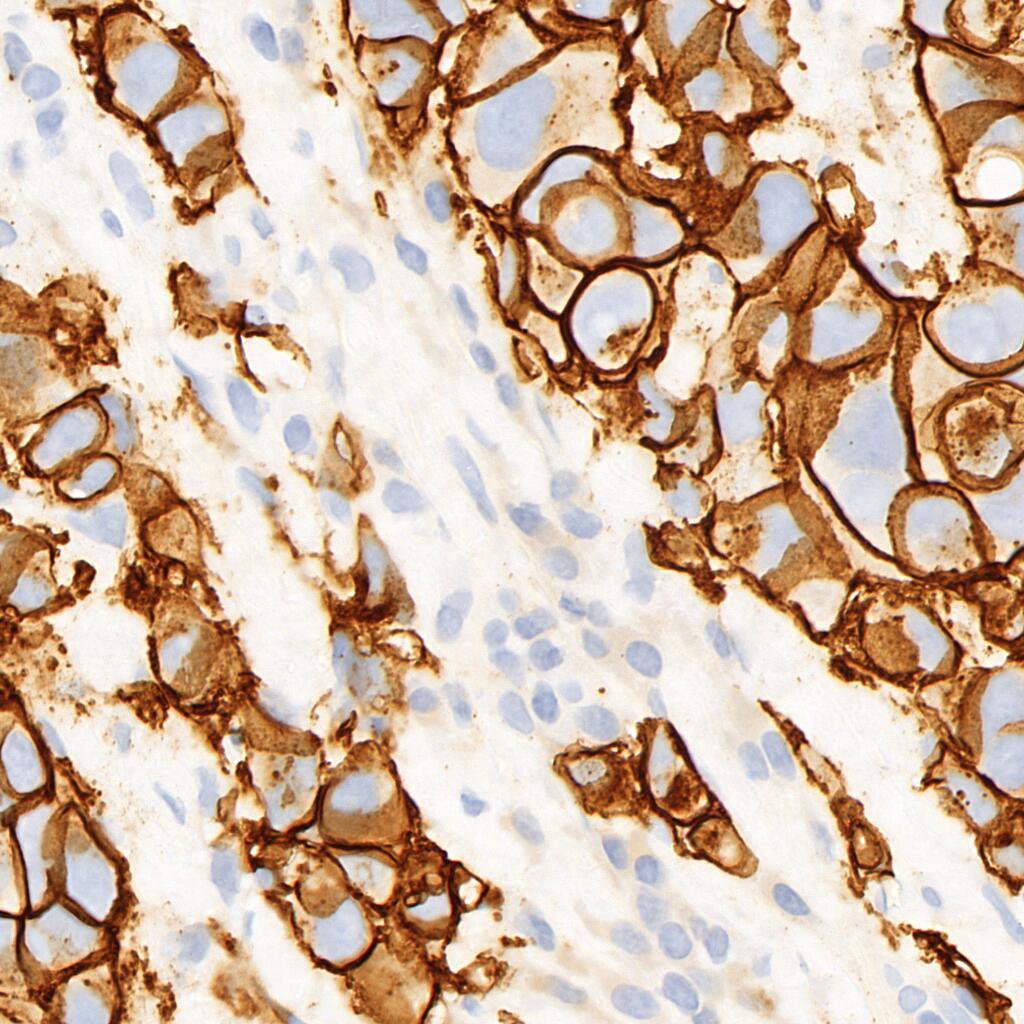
HER2 immunohistochemistry of breast cancer at high magnification.
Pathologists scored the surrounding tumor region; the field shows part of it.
{"region_her2_ihc_score": "3+", "interpretation": "positive"}